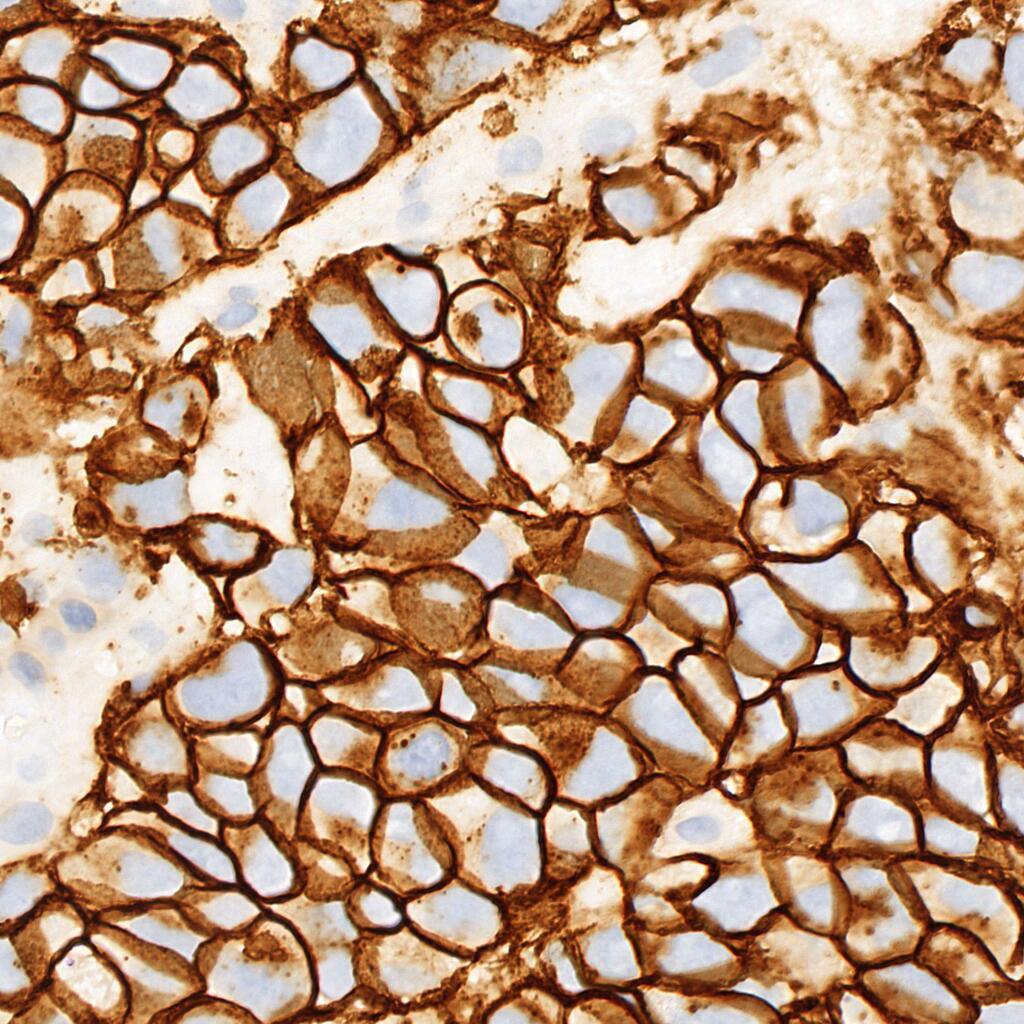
Immunostain for HER2 (ERBB2) on breast carcinoma, high-power view.
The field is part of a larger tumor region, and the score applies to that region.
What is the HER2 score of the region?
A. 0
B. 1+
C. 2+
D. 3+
D. 3+